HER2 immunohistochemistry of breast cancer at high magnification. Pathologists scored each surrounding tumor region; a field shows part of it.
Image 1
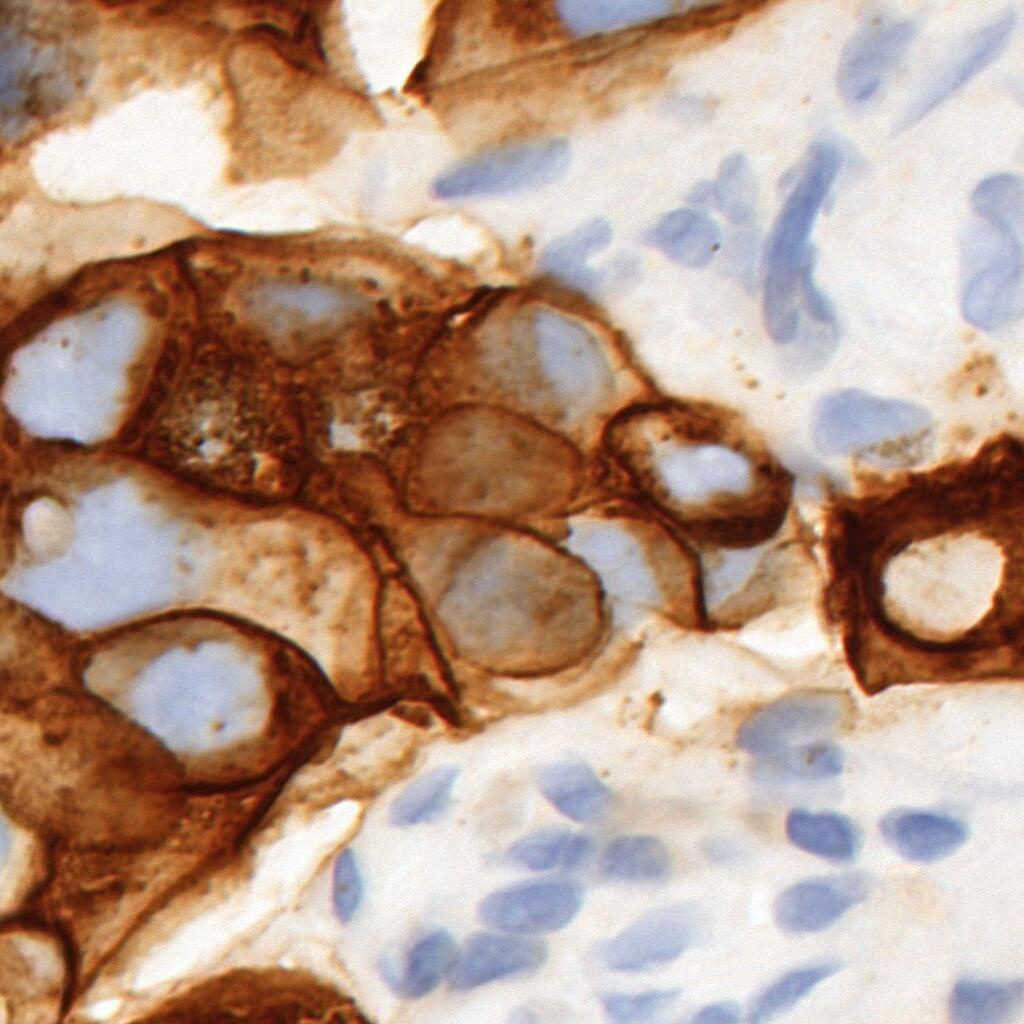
The region scores 3+, which is positive.
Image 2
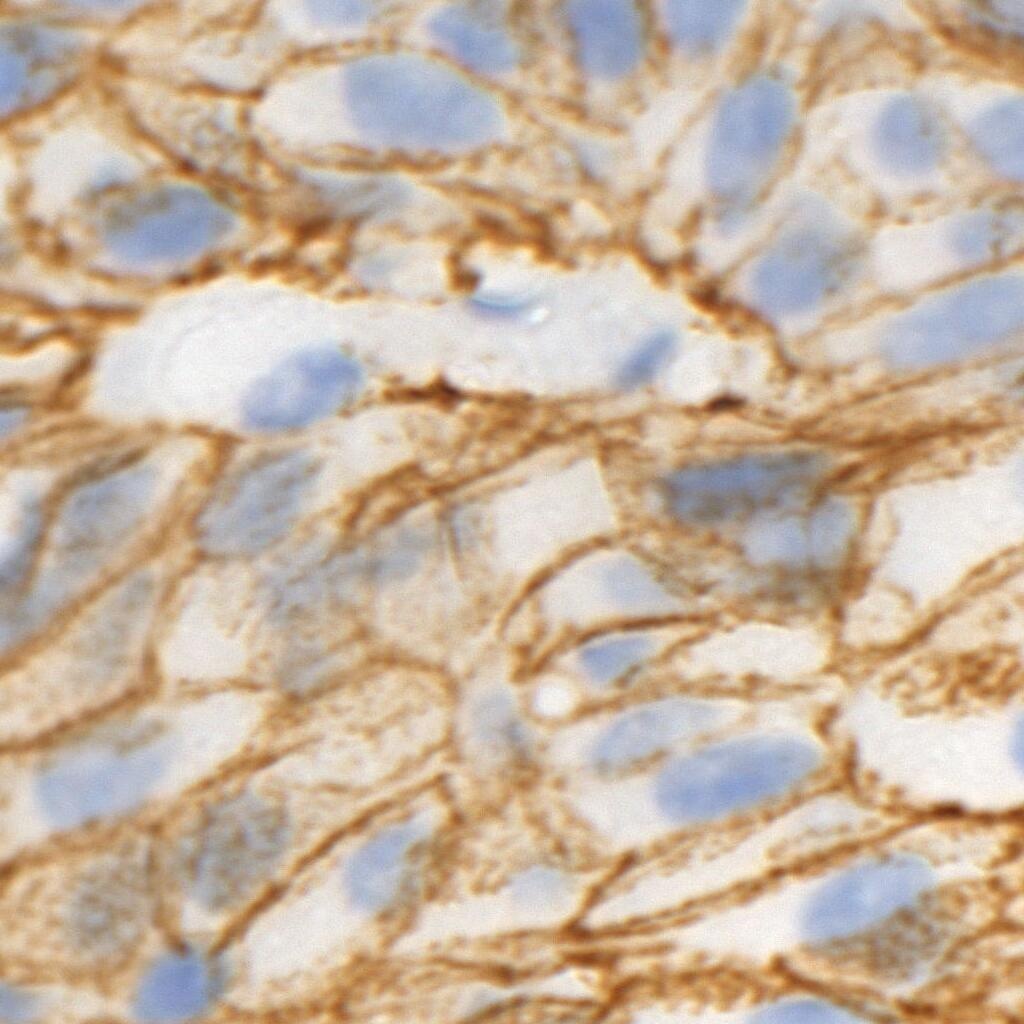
The region is equivocal for HER2 by immunohistochemistry (score 2+).